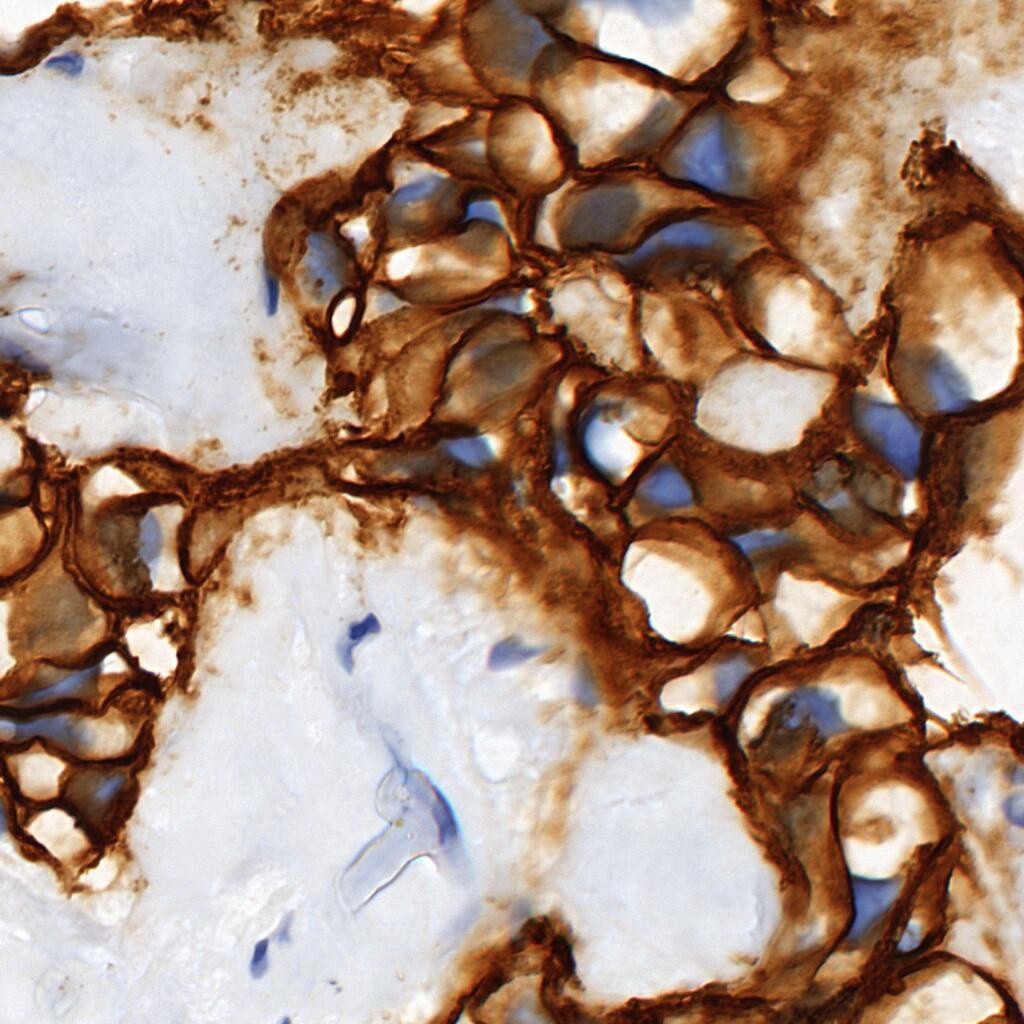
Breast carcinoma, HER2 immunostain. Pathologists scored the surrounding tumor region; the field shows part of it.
HER2 score of the region: 3+, positive. This score means strong, complete circumferential membrane staining in more than 10% of tumor cells.